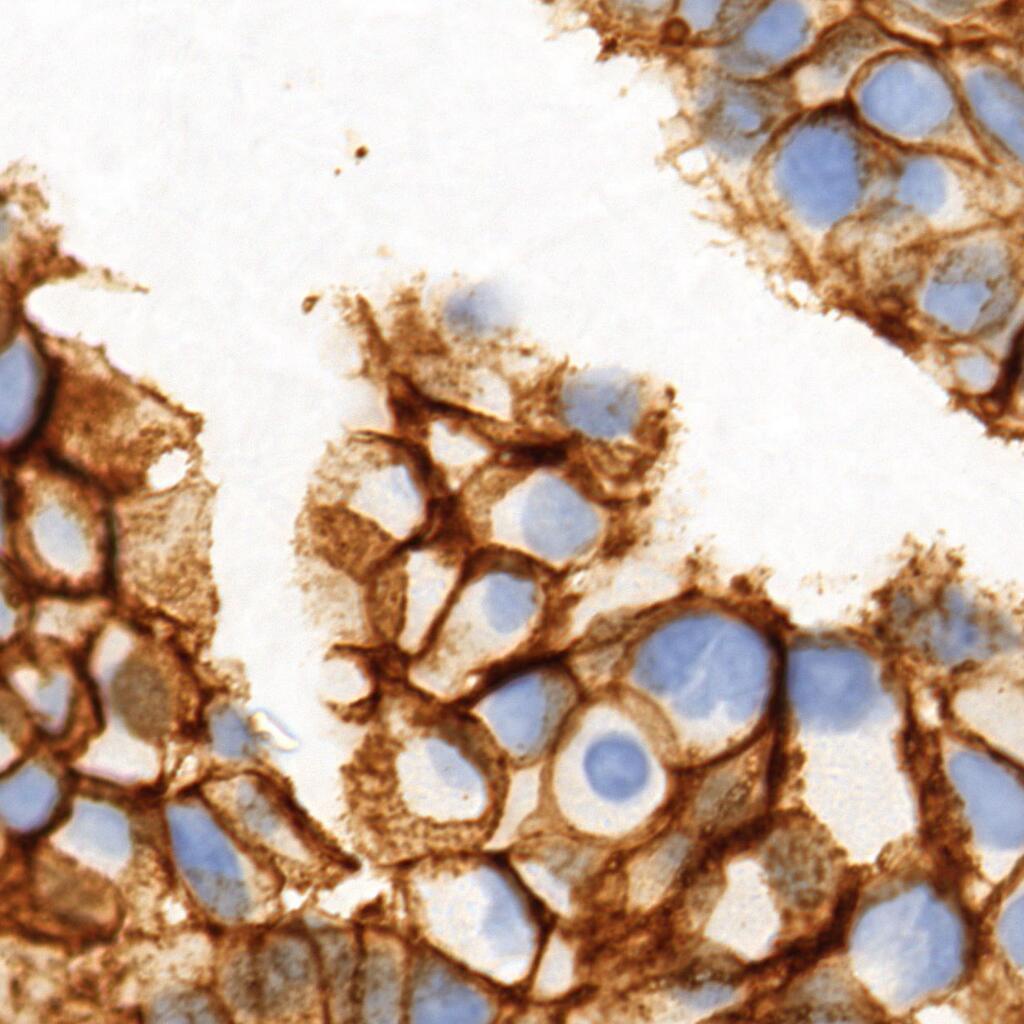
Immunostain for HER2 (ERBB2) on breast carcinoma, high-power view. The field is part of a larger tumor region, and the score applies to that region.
The region scores 3+, a score defined as strong, complete circumferential membrane staining in more than 10% of tumor cells. The result is positive.